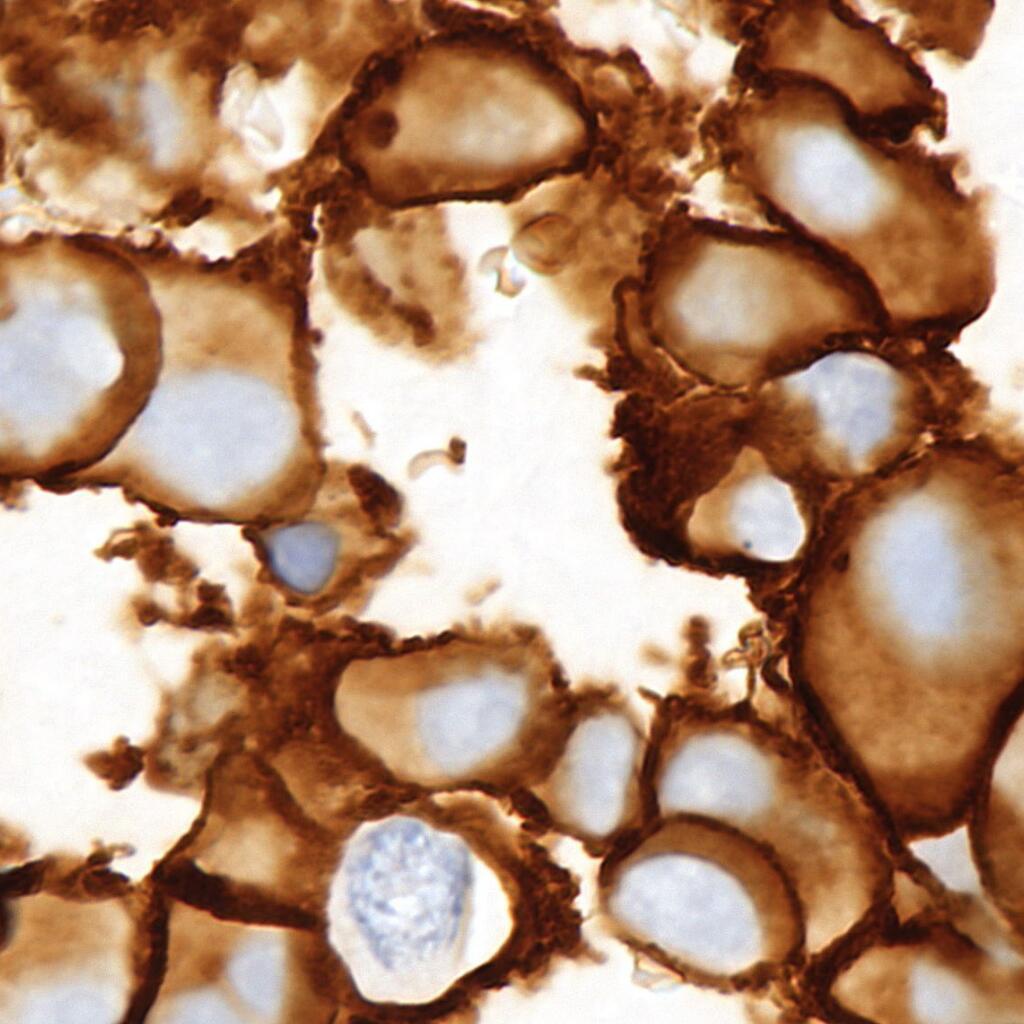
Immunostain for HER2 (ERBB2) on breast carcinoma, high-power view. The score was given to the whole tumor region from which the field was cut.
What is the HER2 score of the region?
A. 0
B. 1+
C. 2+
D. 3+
D. 3+